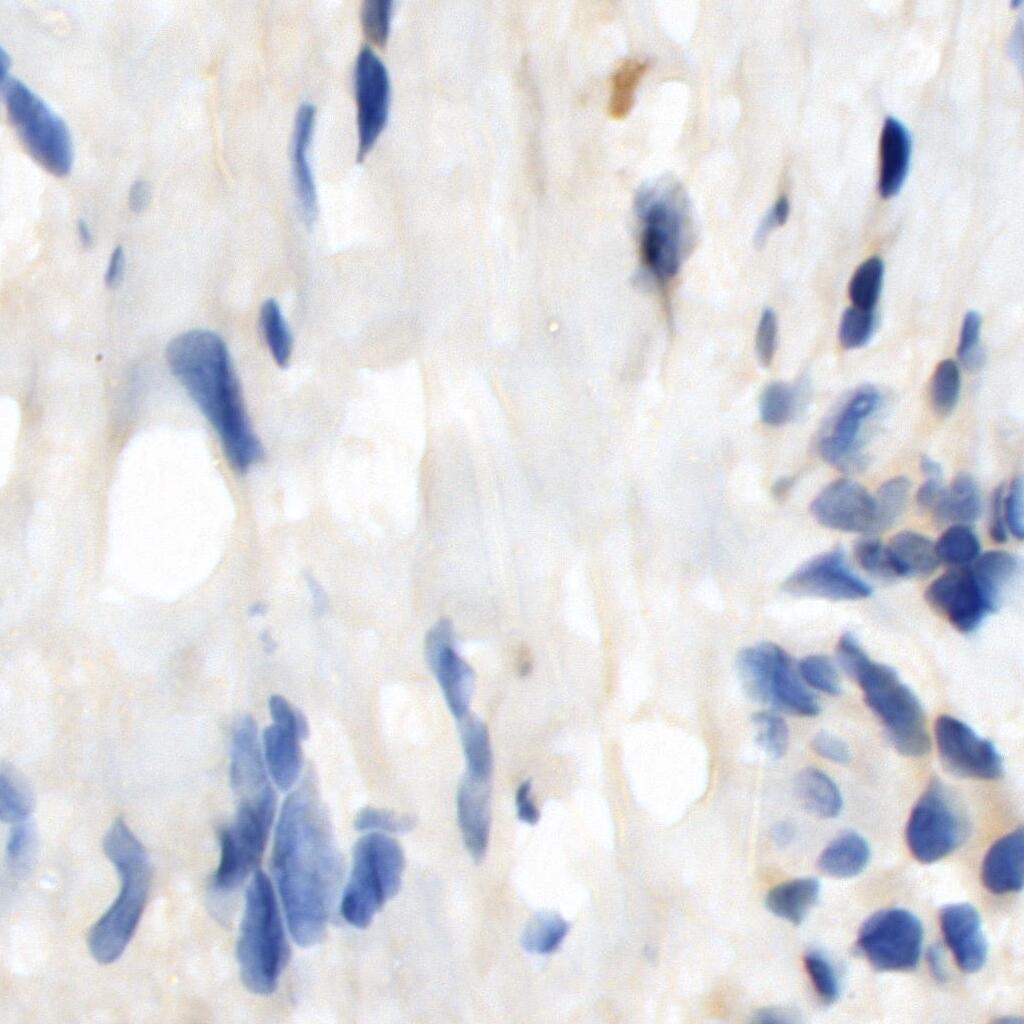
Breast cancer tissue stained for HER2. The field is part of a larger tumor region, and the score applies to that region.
{"region_her2_ihc_score": "0", "interpretation": "negative"}